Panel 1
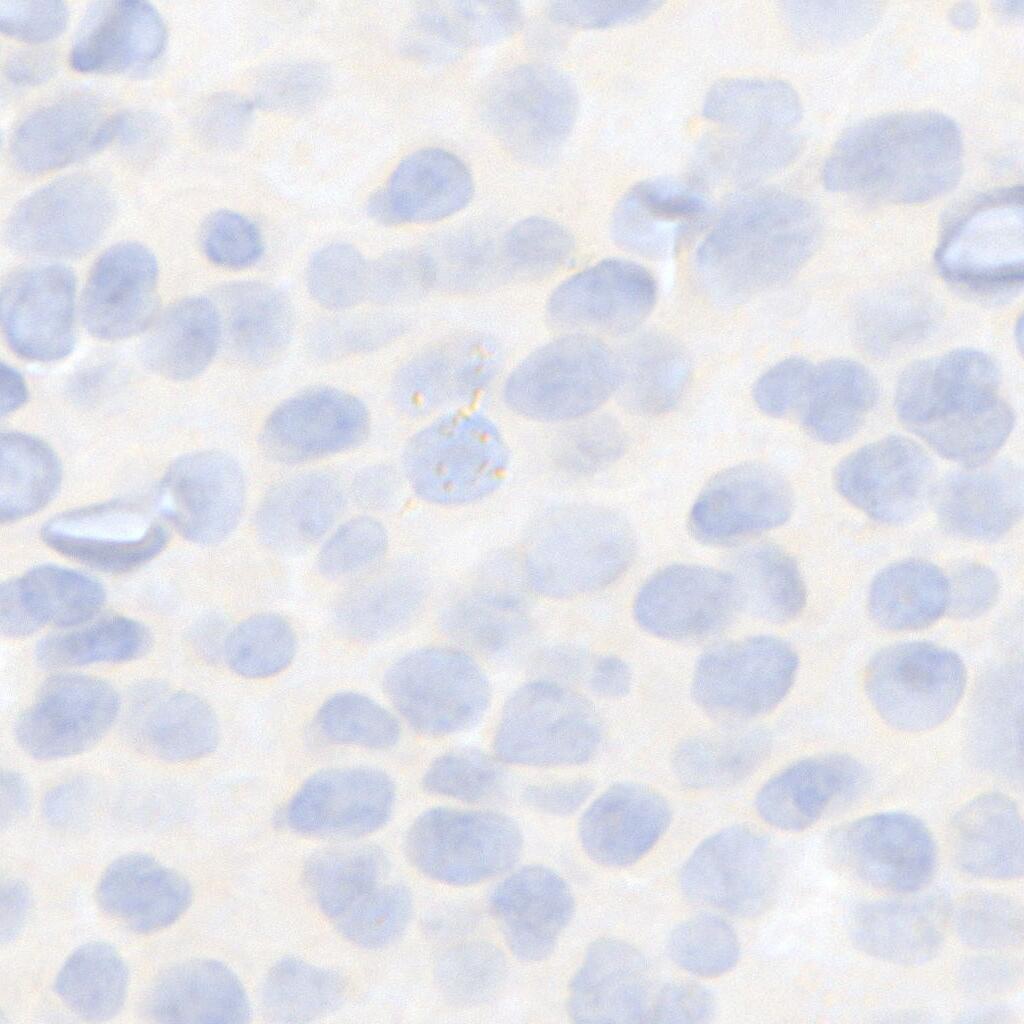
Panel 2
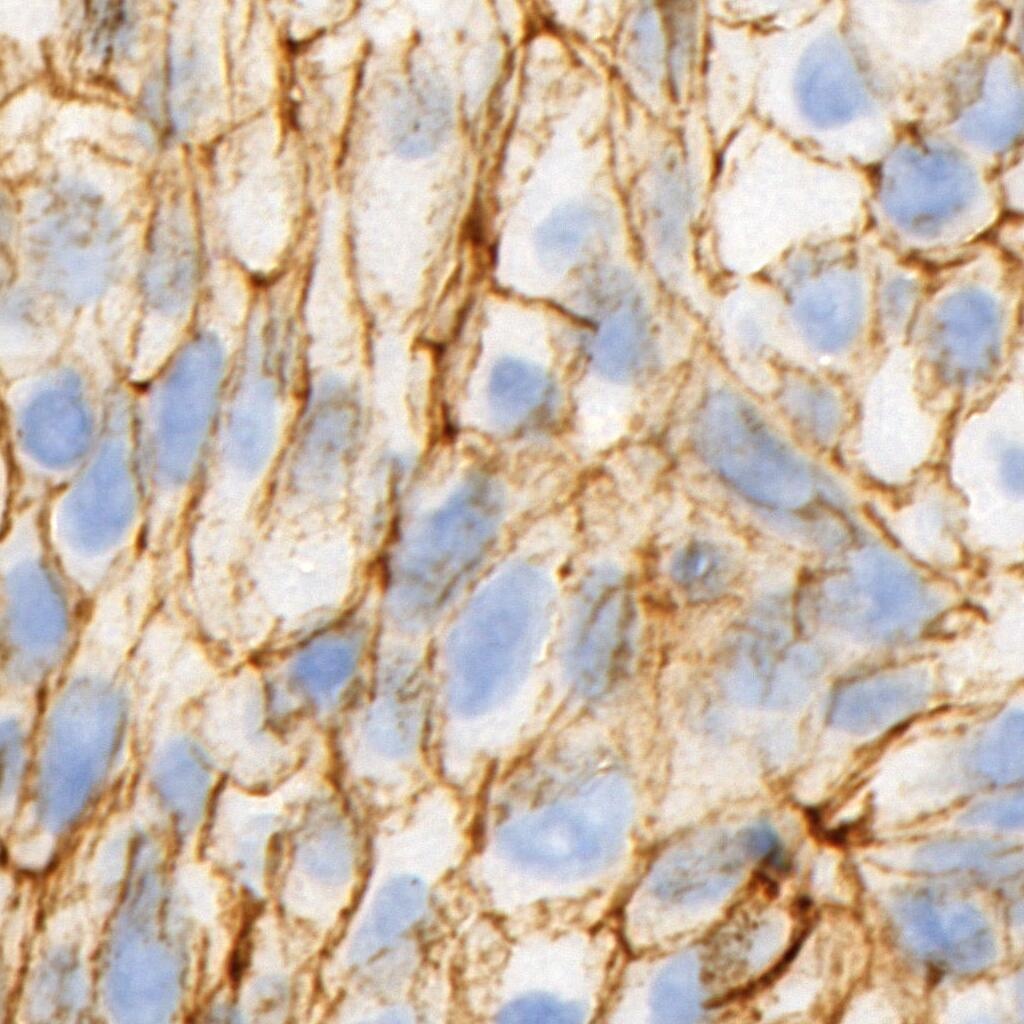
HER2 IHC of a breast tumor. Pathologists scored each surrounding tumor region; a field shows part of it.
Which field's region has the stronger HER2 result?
The region of Panel 2 (2+) scores higher than the region of Panel 1 (0).
Panel 1: negative.
Panel 2: equivocal.